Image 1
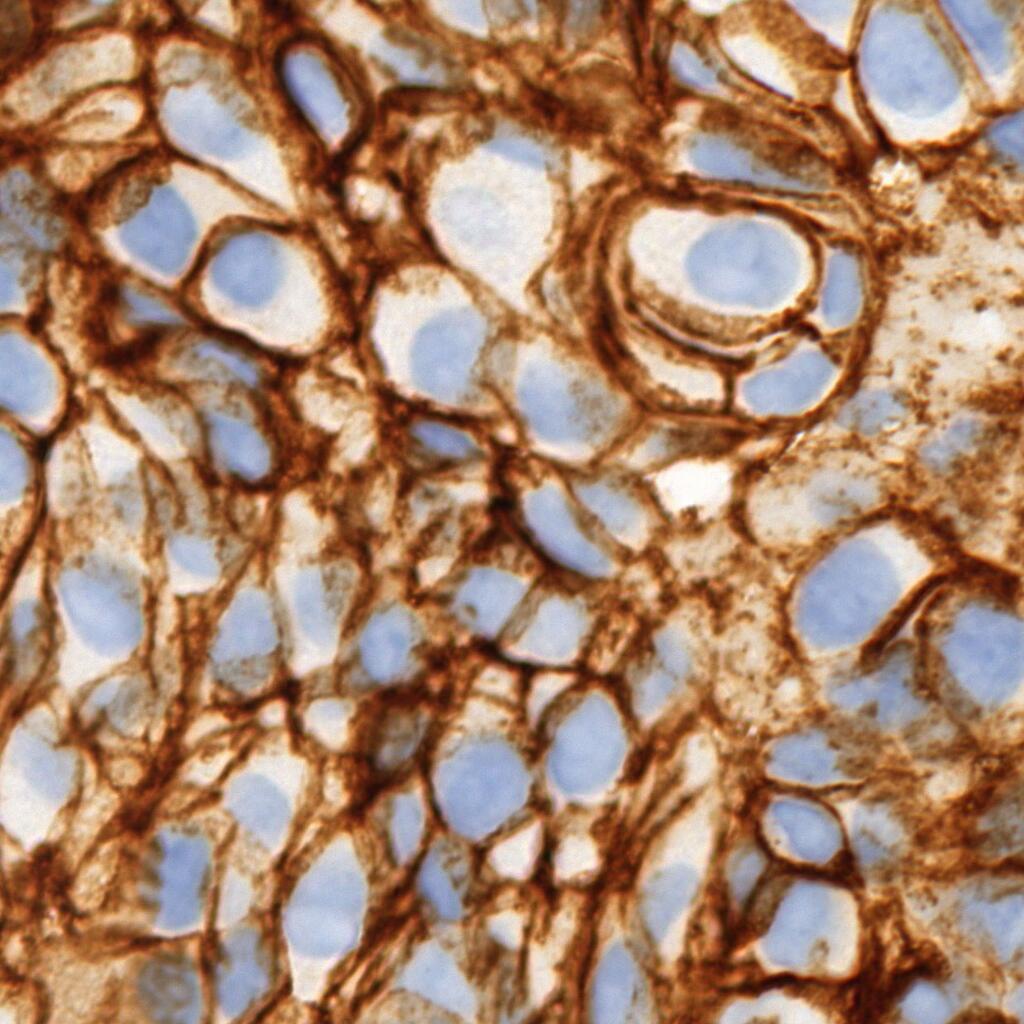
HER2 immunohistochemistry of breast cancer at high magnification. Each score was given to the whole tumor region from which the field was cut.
The region scores 3+, a score defined as intense, complete circumferential membrane staining in over 10% of tumor cells. The result is positive.
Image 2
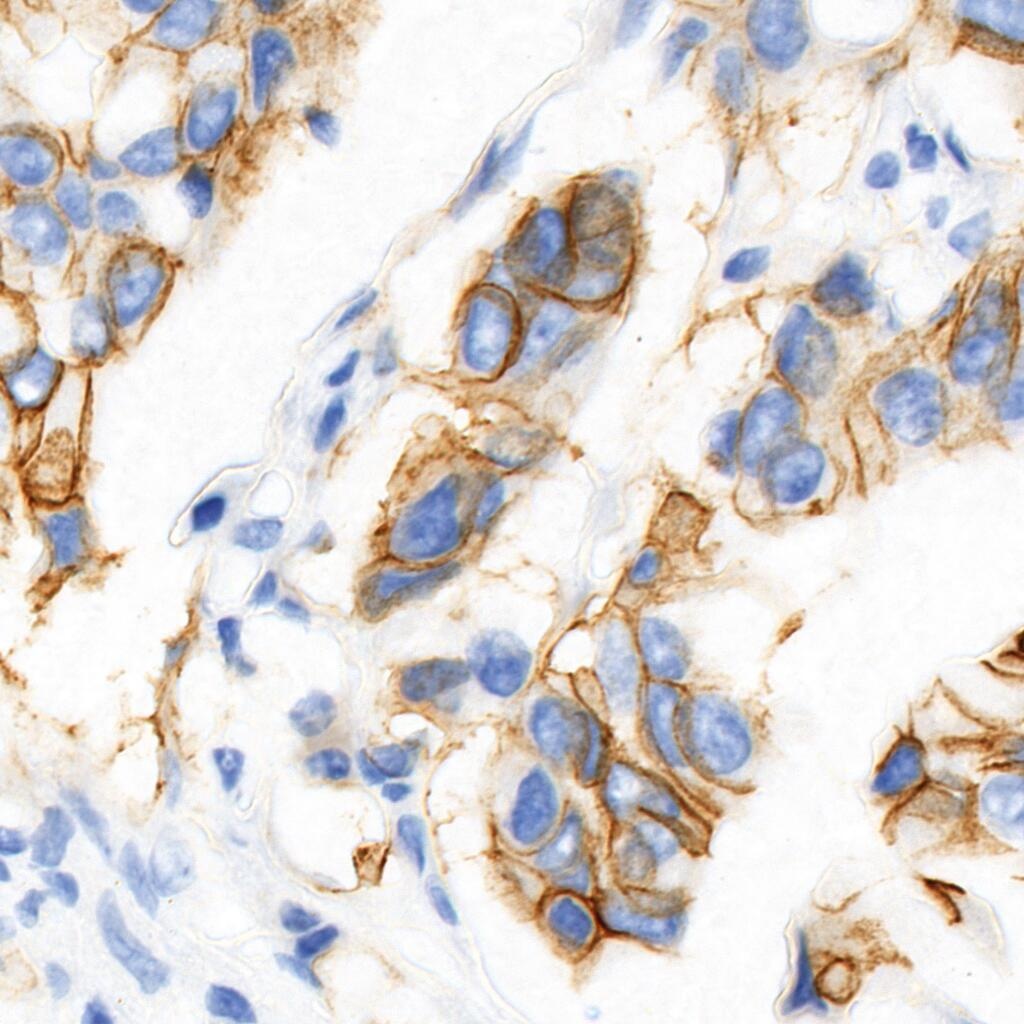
The region is equivocal for HER2 by immunohistochemistry (score 2+).